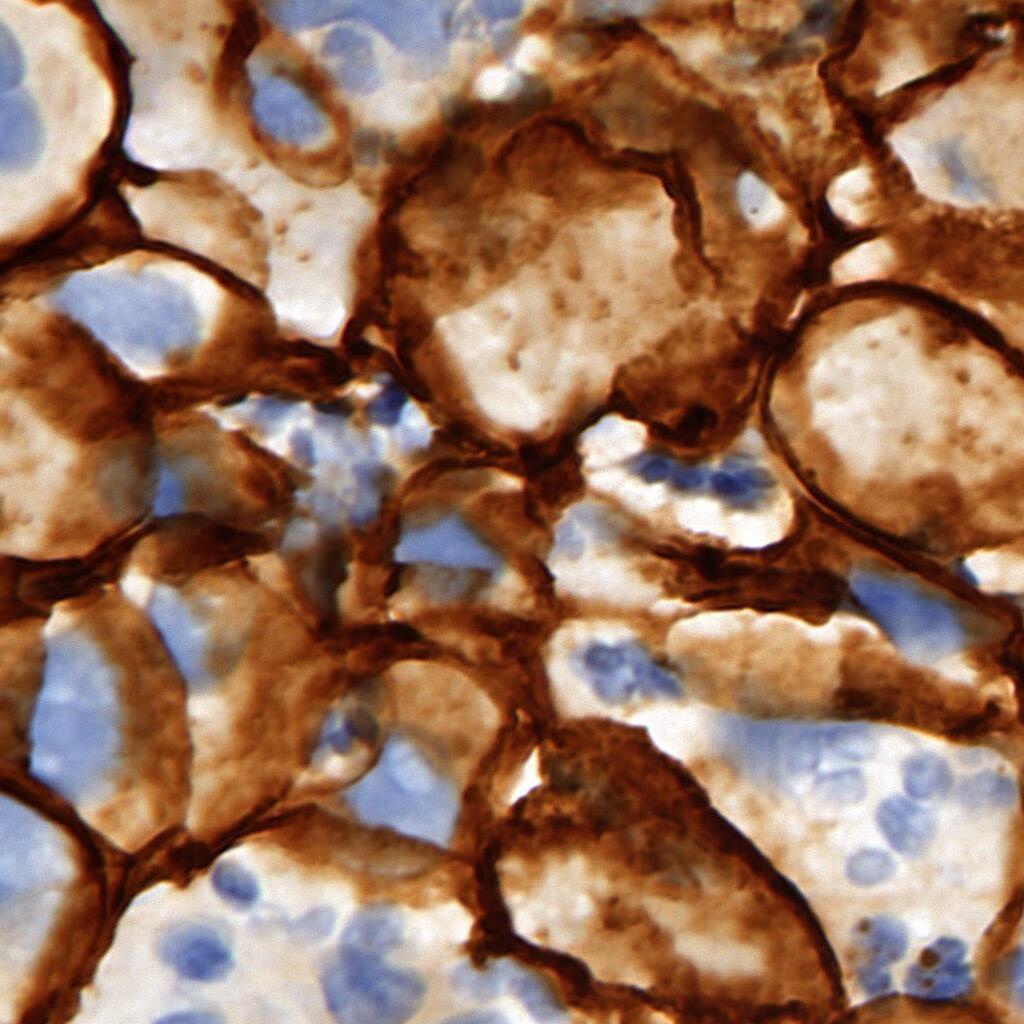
Breast carcinoma, HER2 immunostain.
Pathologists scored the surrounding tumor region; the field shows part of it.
HER2 score of the region: 3+
Interpretation: positive